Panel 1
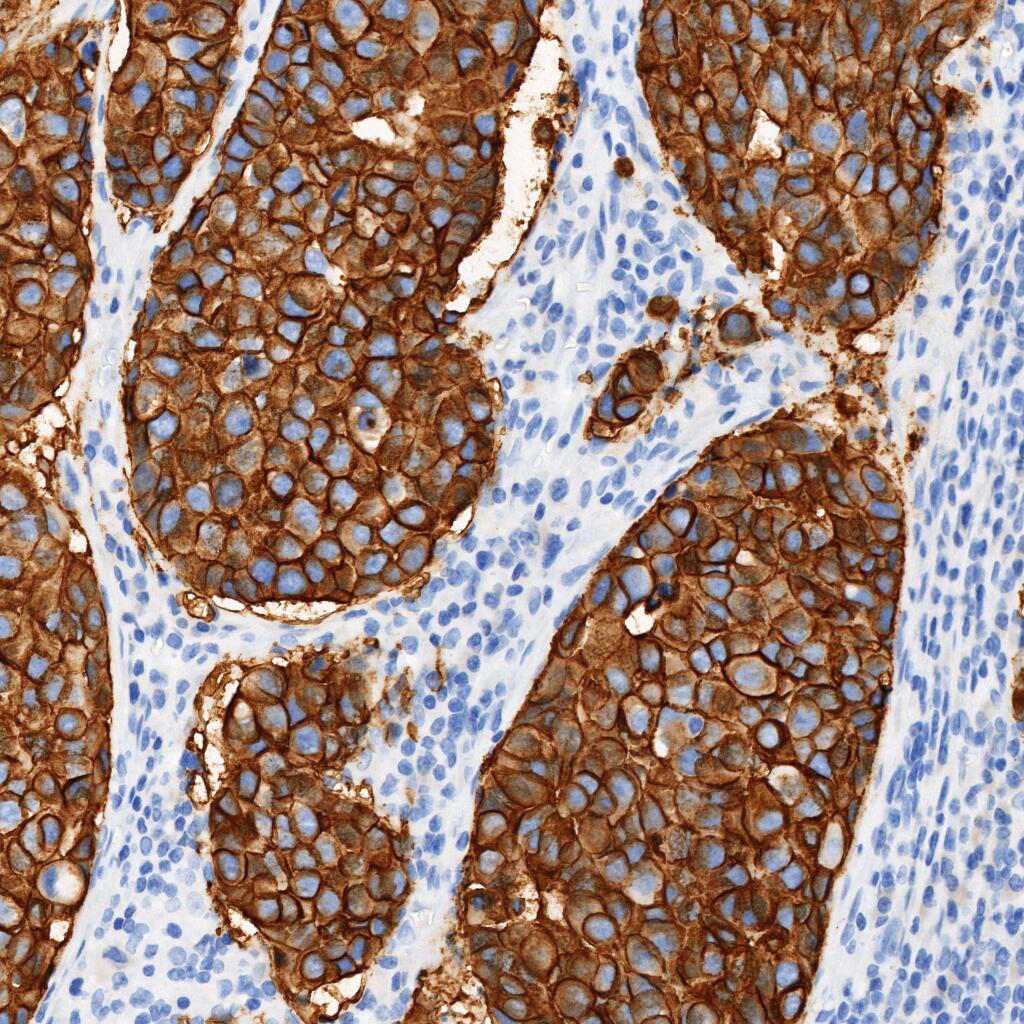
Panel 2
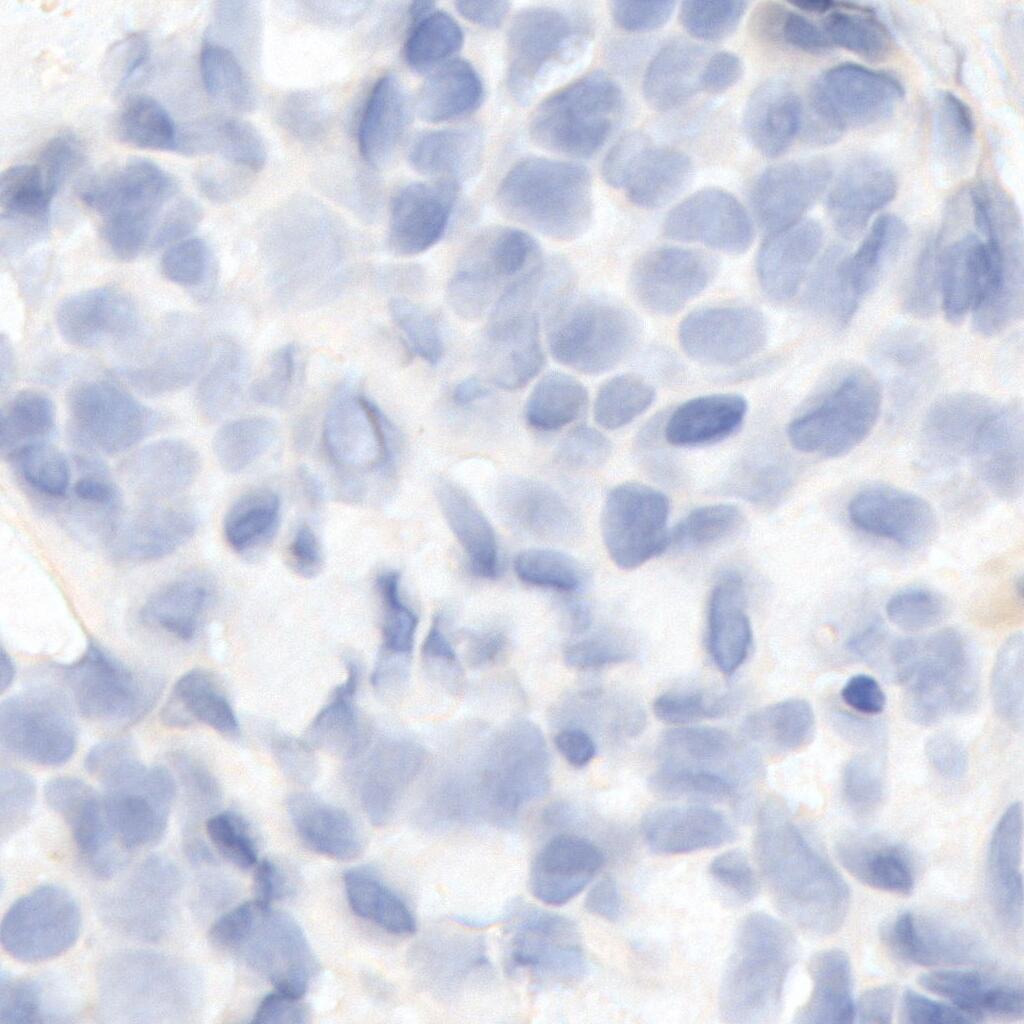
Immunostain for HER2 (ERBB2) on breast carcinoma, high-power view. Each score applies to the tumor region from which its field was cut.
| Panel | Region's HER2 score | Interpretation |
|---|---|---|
| 1 | 3+ | positive |
| 2 | 0 | negative |